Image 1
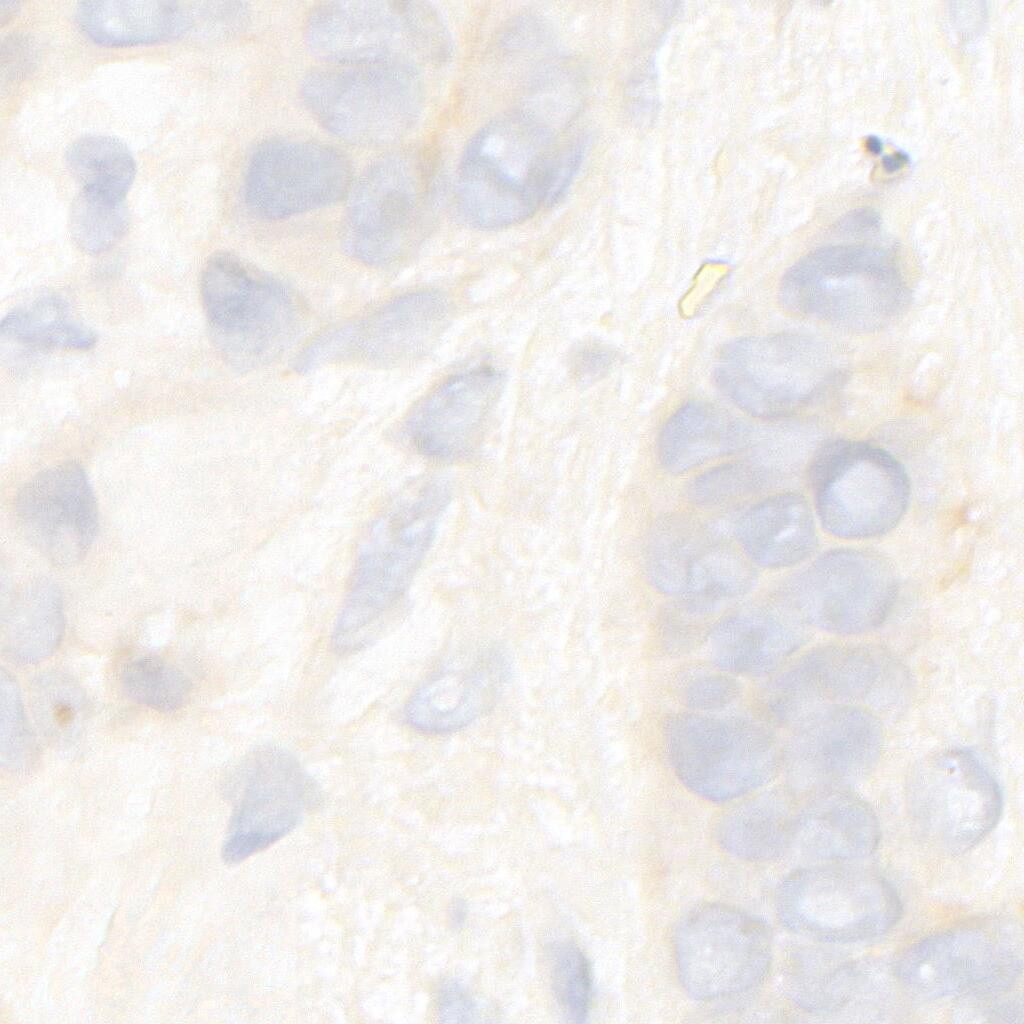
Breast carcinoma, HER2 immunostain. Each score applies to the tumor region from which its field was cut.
IHC score of the tumor region: 0 (negative). A patient's HER2 score is read over the whole tumor, not one field.
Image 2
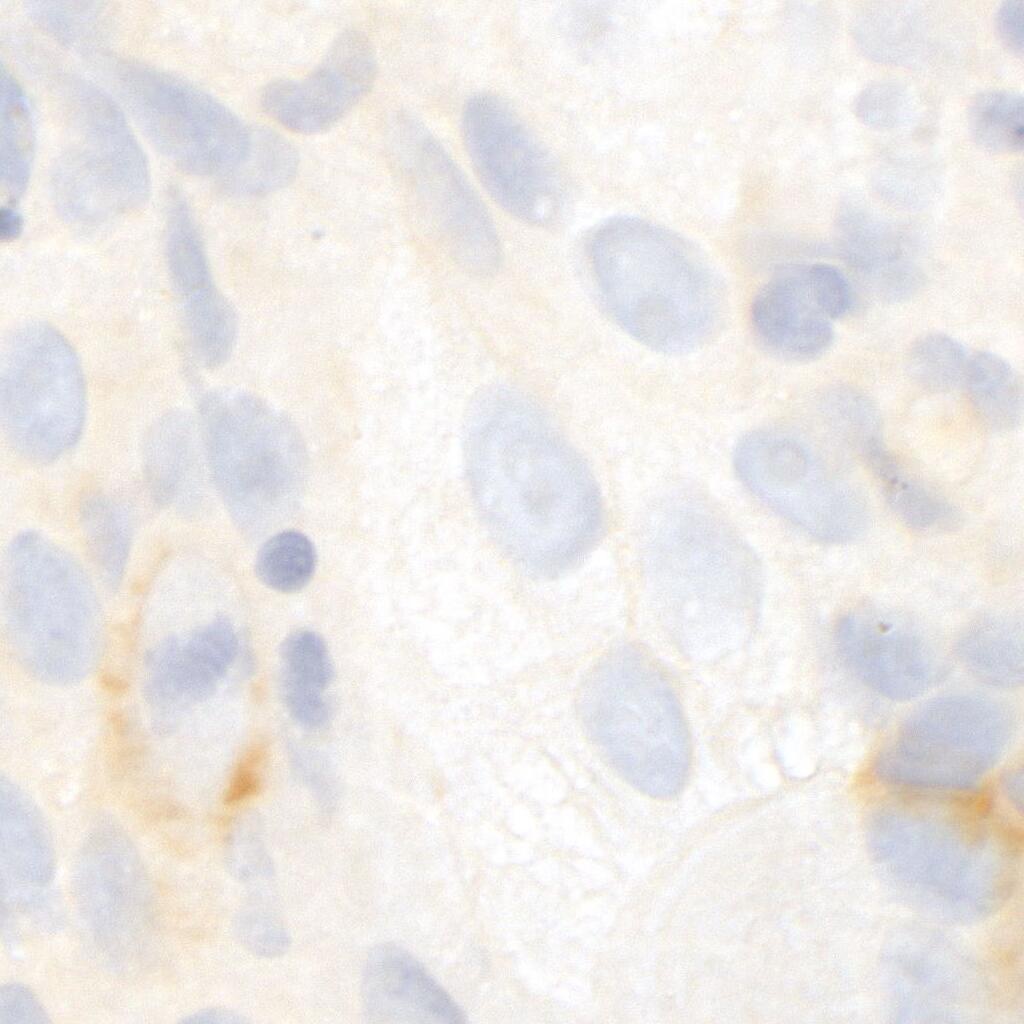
The region is negative for HER2 by immunohistochemistry (score 1+).
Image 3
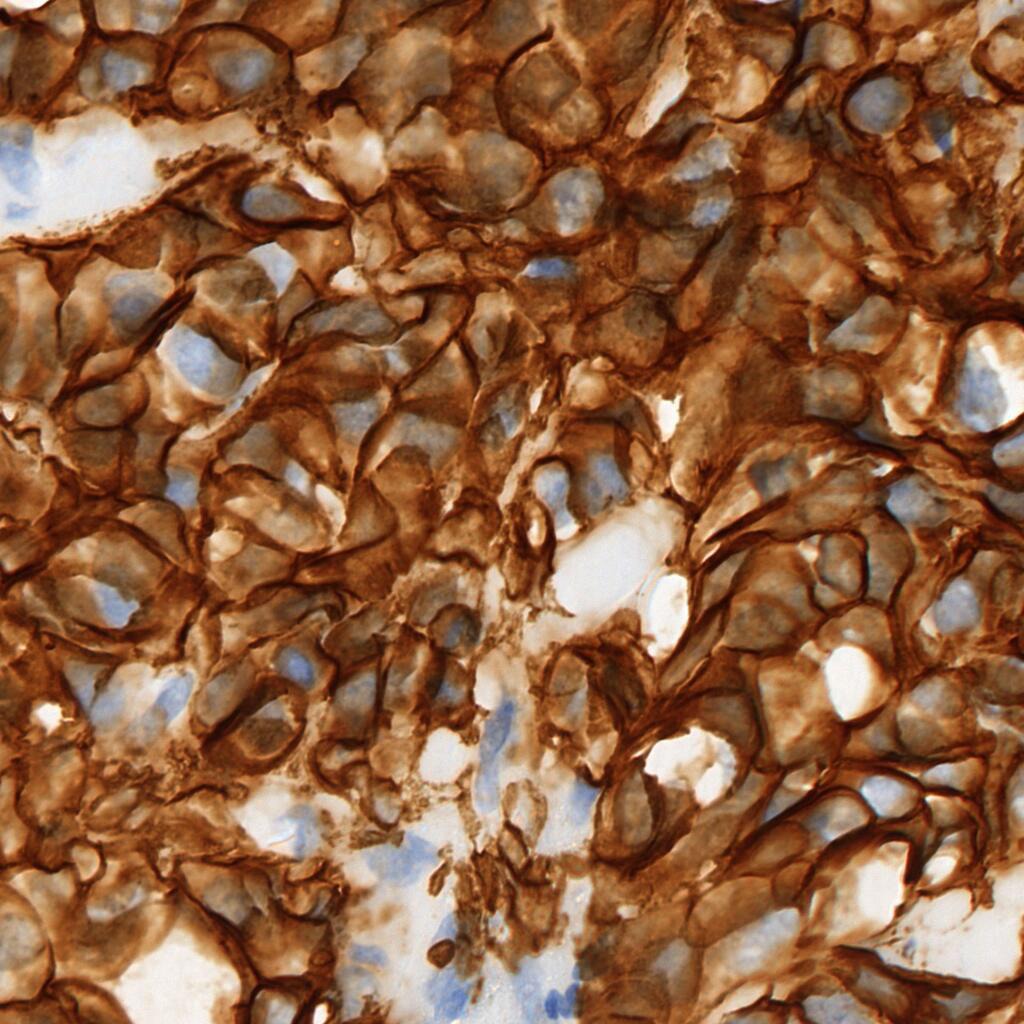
Region's HER2 IHC score: 3+ (positive).
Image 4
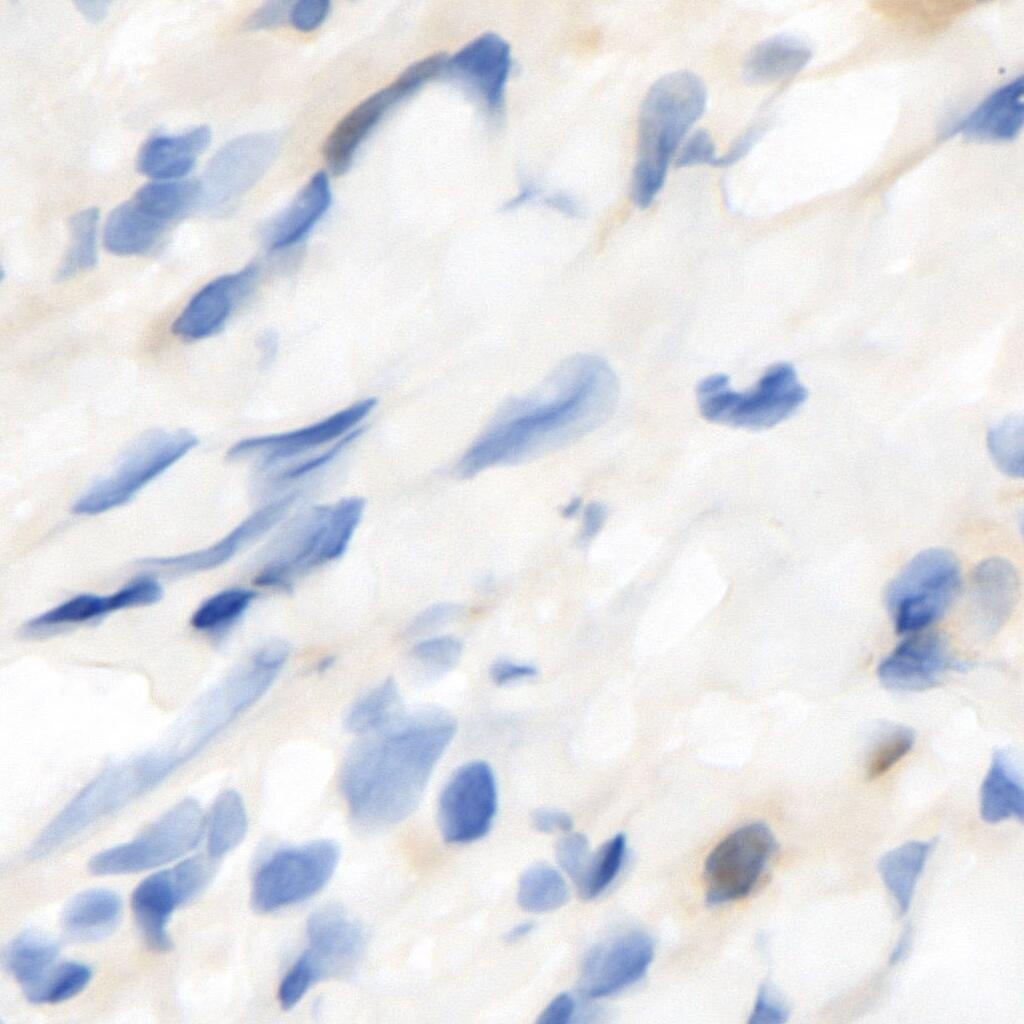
IHC score of the tumor region: 0, negative.